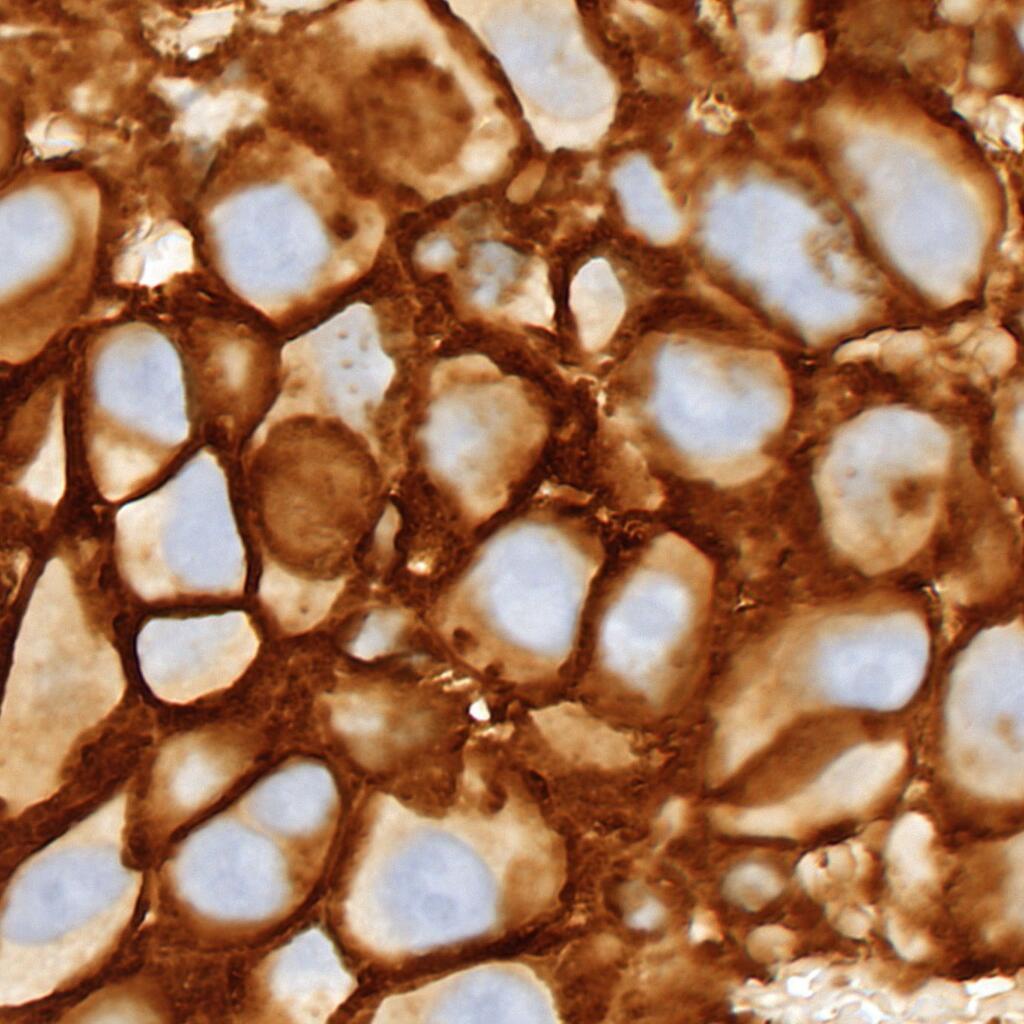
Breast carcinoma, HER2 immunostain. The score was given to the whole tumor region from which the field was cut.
The region scores 3+, a score defined as strong, complete circumferential membrane staining in more than 10% of tumor cells. The result is positive.